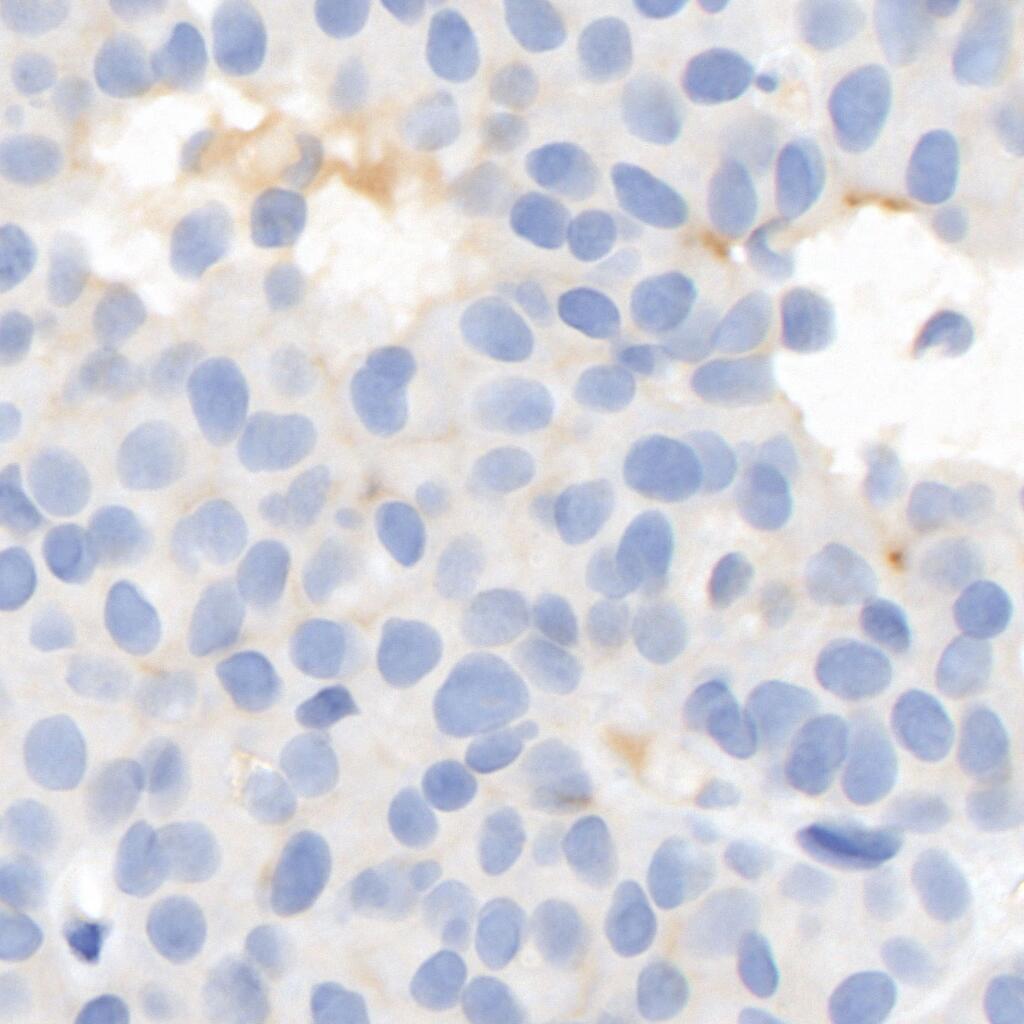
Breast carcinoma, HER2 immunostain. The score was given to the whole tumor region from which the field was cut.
IHC score of the tumor region: 0 (negative).